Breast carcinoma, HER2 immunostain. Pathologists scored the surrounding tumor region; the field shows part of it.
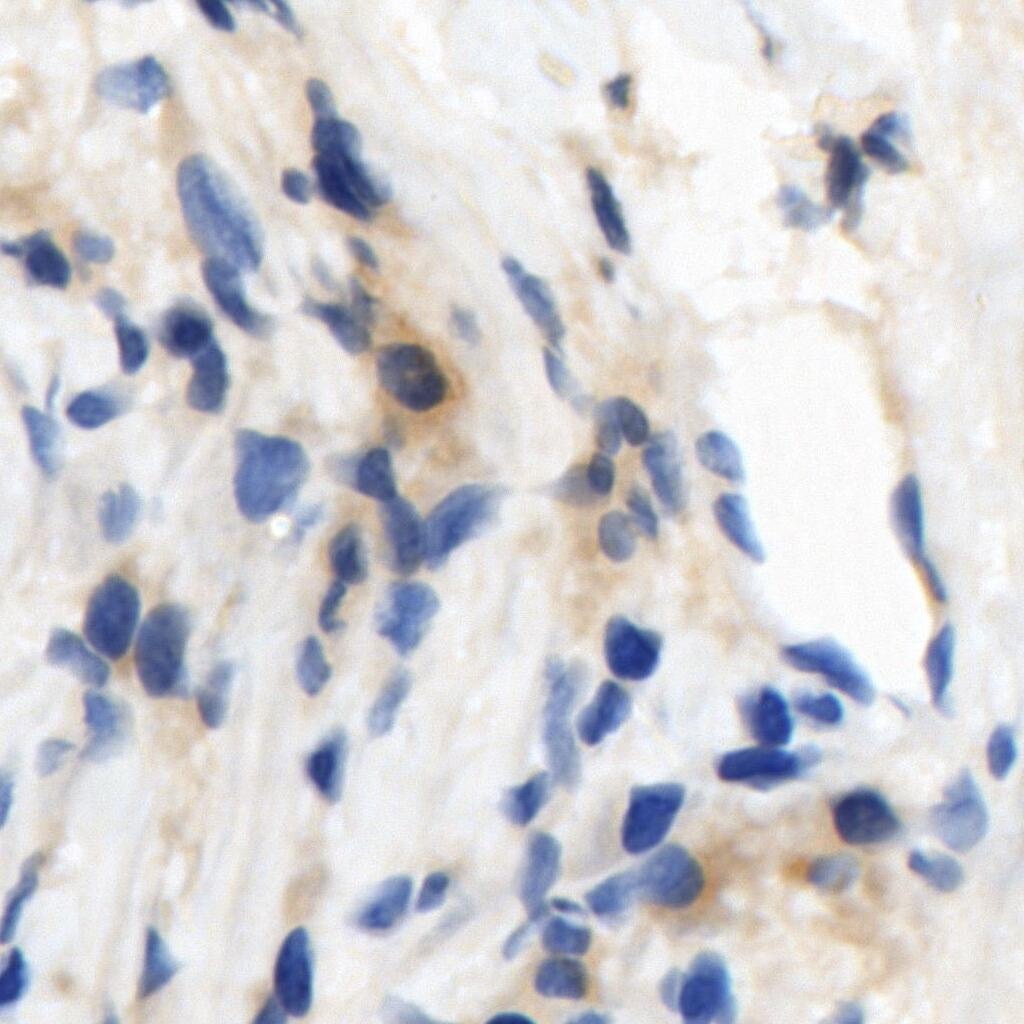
Region's HER2 IHC score: 0, negative.